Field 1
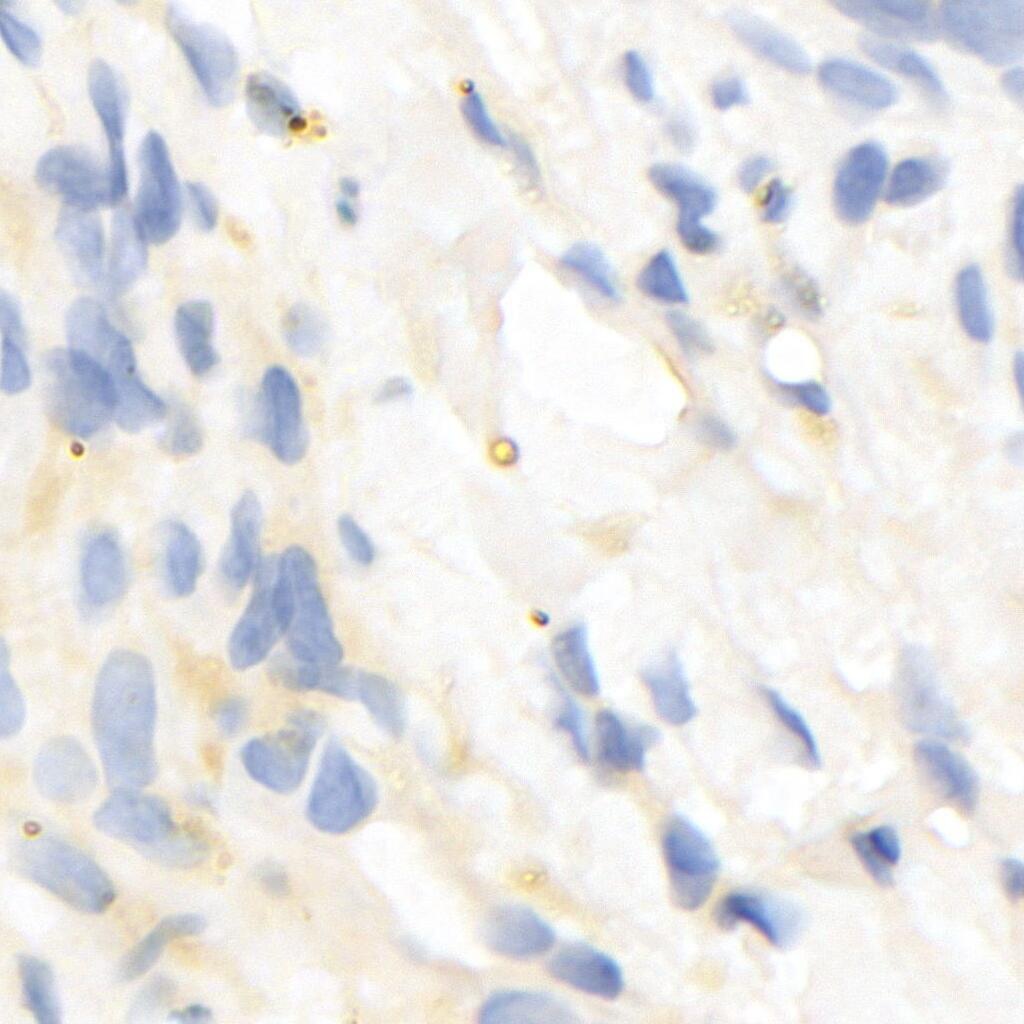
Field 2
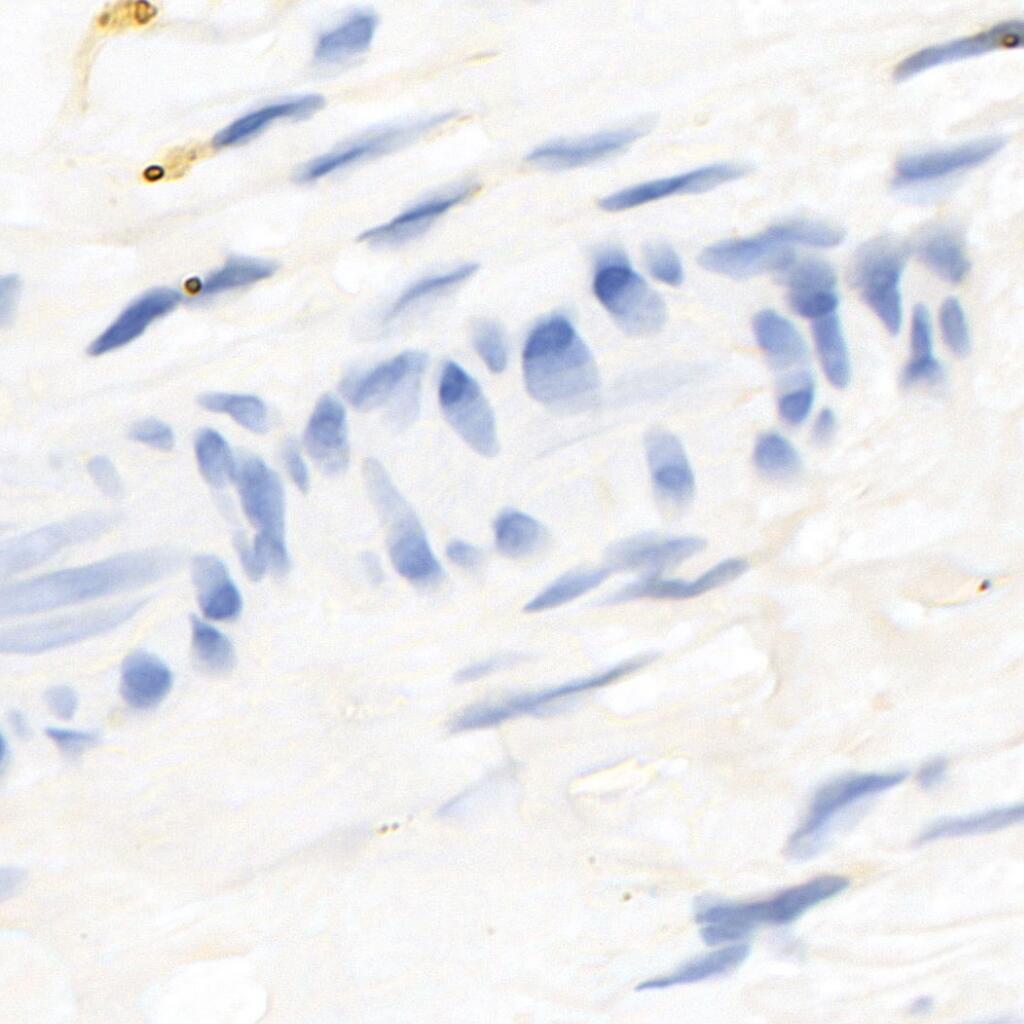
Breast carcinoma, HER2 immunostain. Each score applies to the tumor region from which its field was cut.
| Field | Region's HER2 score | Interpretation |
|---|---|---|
| 1 | 0 | negative |
| 2 | 0 | negative |